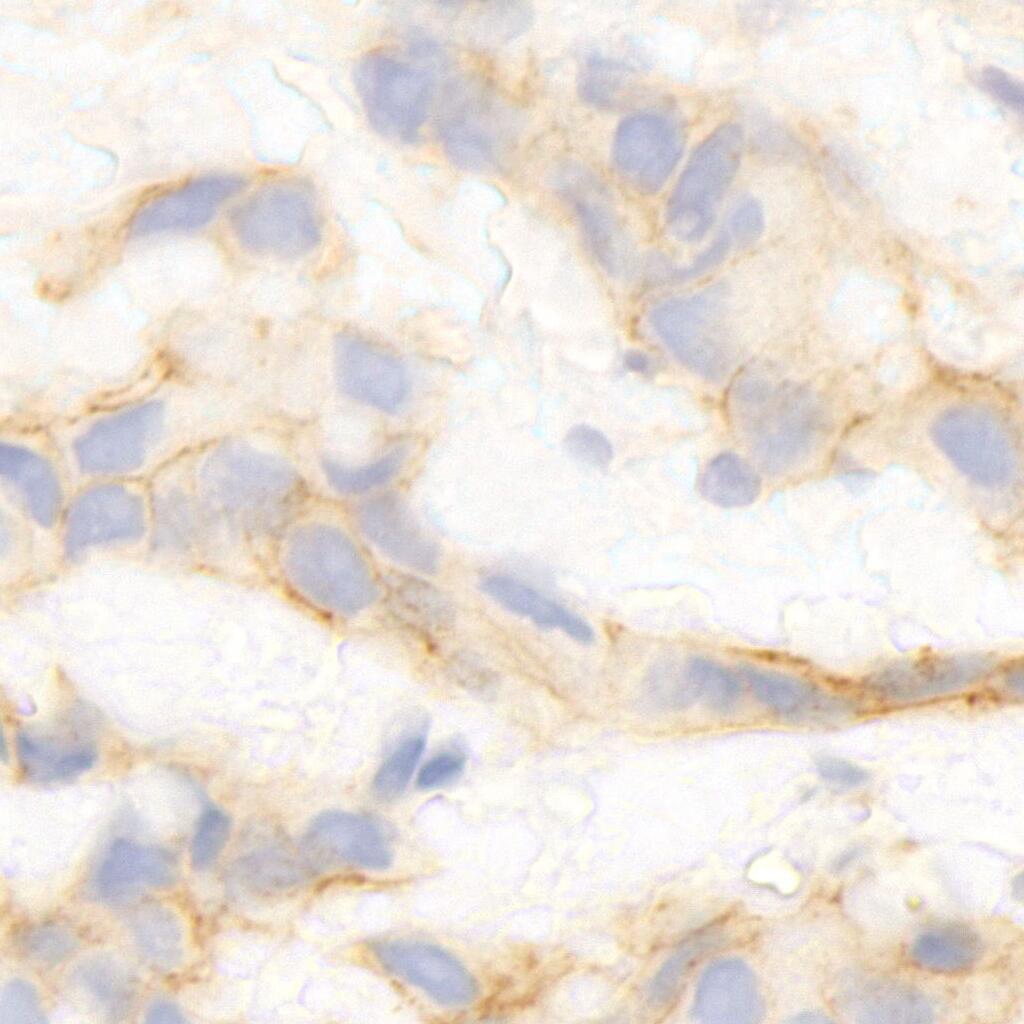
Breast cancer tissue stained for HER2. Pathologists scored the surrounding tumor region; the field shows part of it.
{"region_her2_score": "1+", "interpretation": "negative"}